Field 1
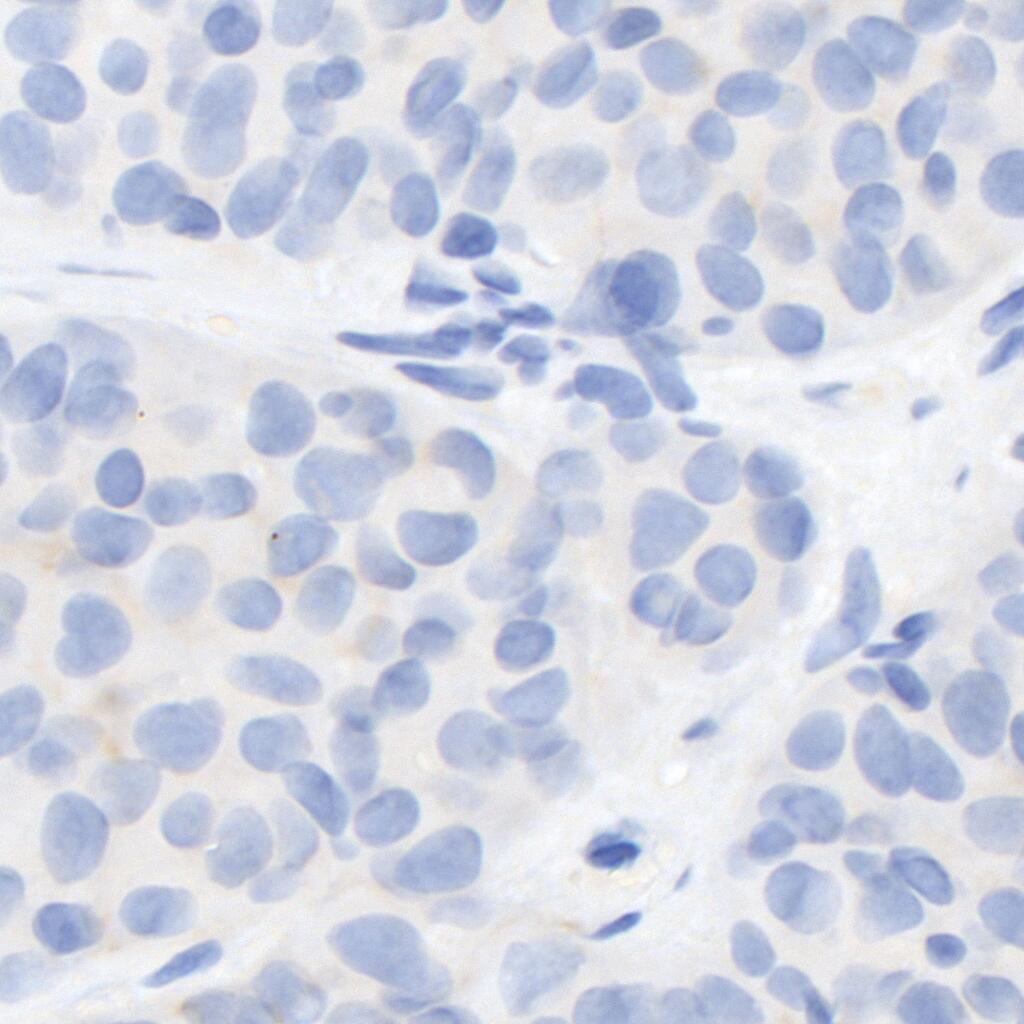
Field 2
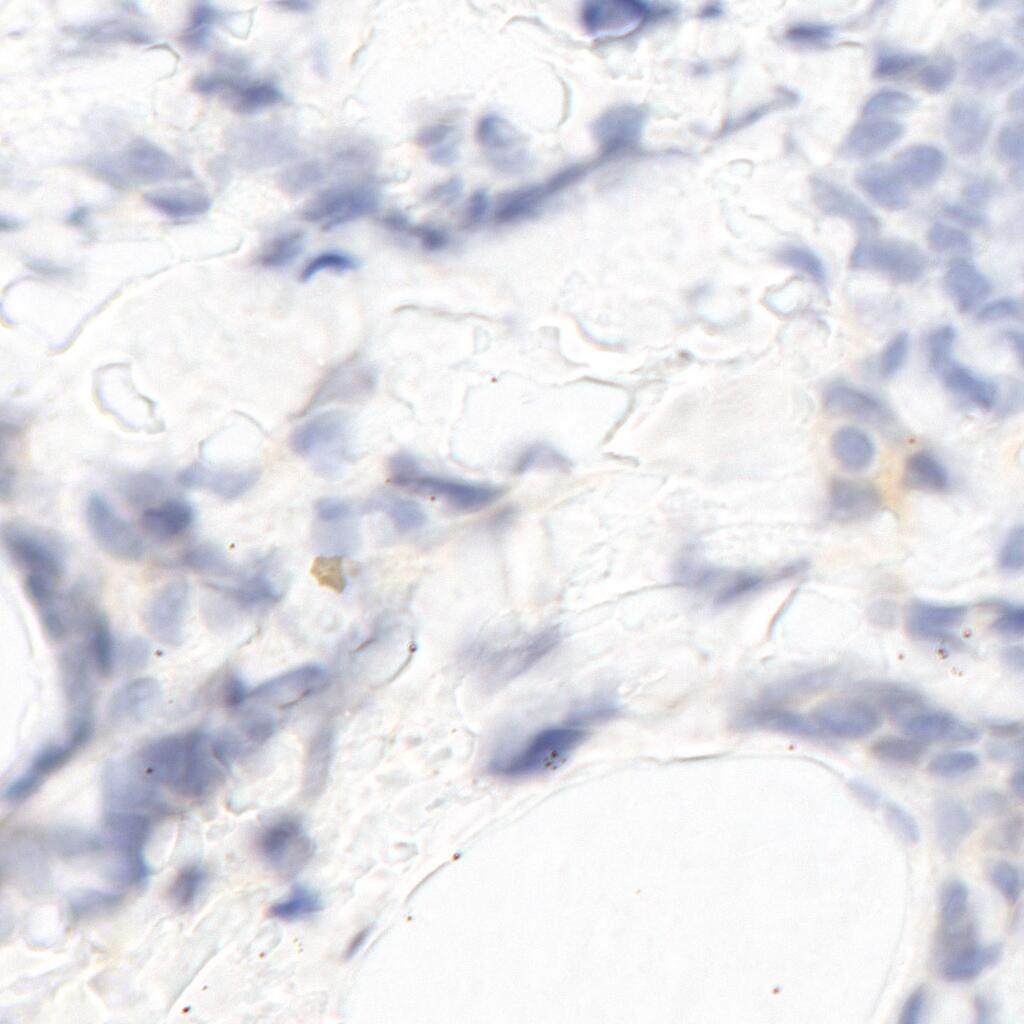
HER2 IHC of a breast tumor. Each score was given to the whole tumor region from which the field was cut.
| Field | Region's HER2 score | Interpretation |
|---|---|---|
| 1 | 0 | negative |
| 2 | 0 | negative |